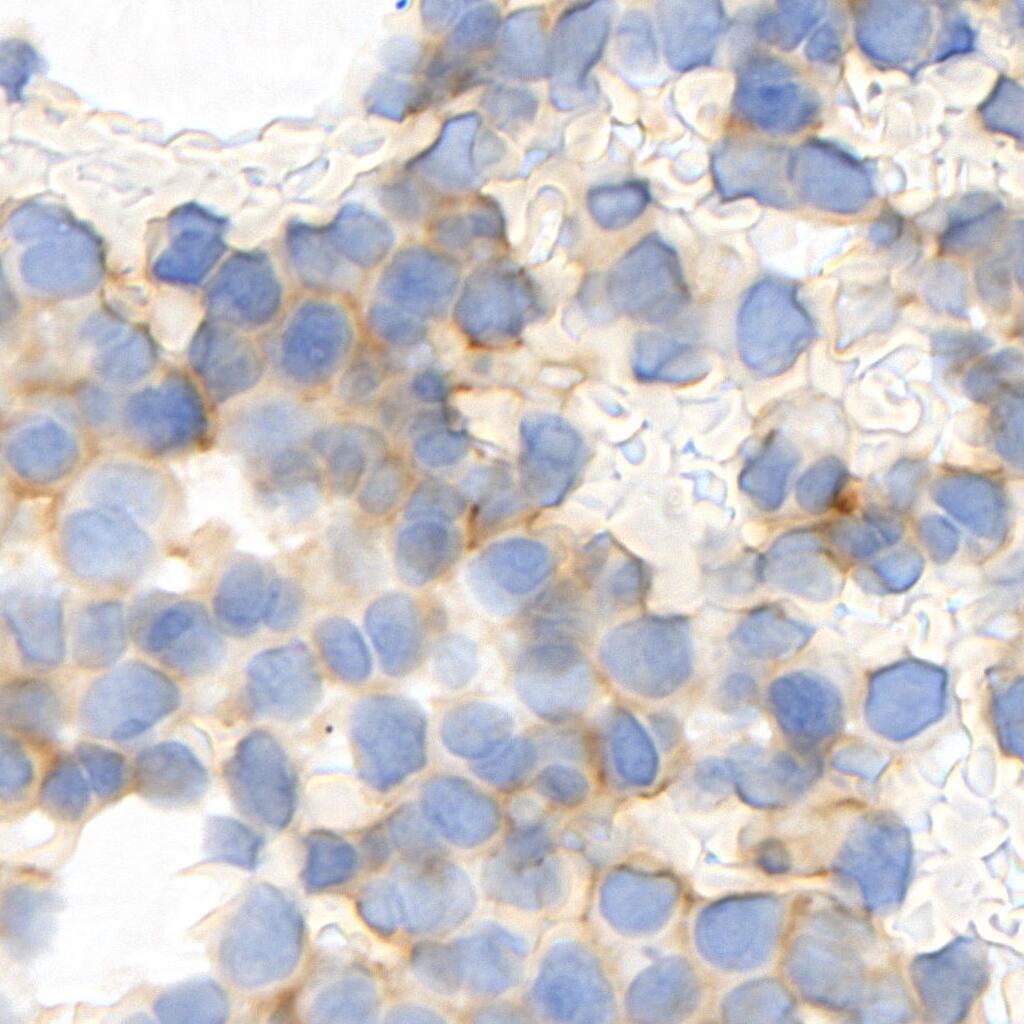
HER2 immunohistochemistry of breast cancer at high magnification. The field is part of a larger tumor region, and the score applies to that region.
IHC score of the tumor region: 1+
Interpretation: negative